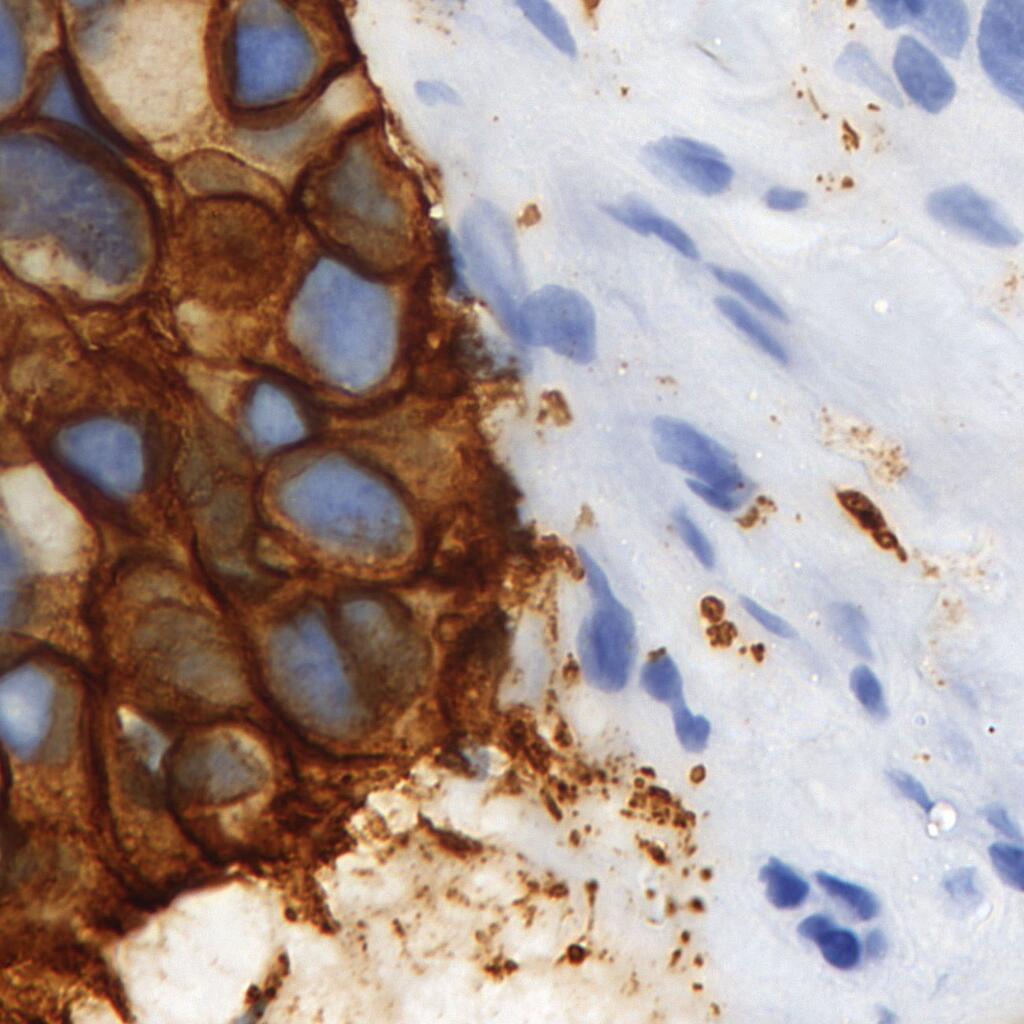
HER2 IHC of a breast tumor.
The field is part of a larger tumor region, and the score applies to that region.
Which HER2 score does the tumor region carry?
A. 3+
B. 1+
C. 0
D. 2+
A. 3+